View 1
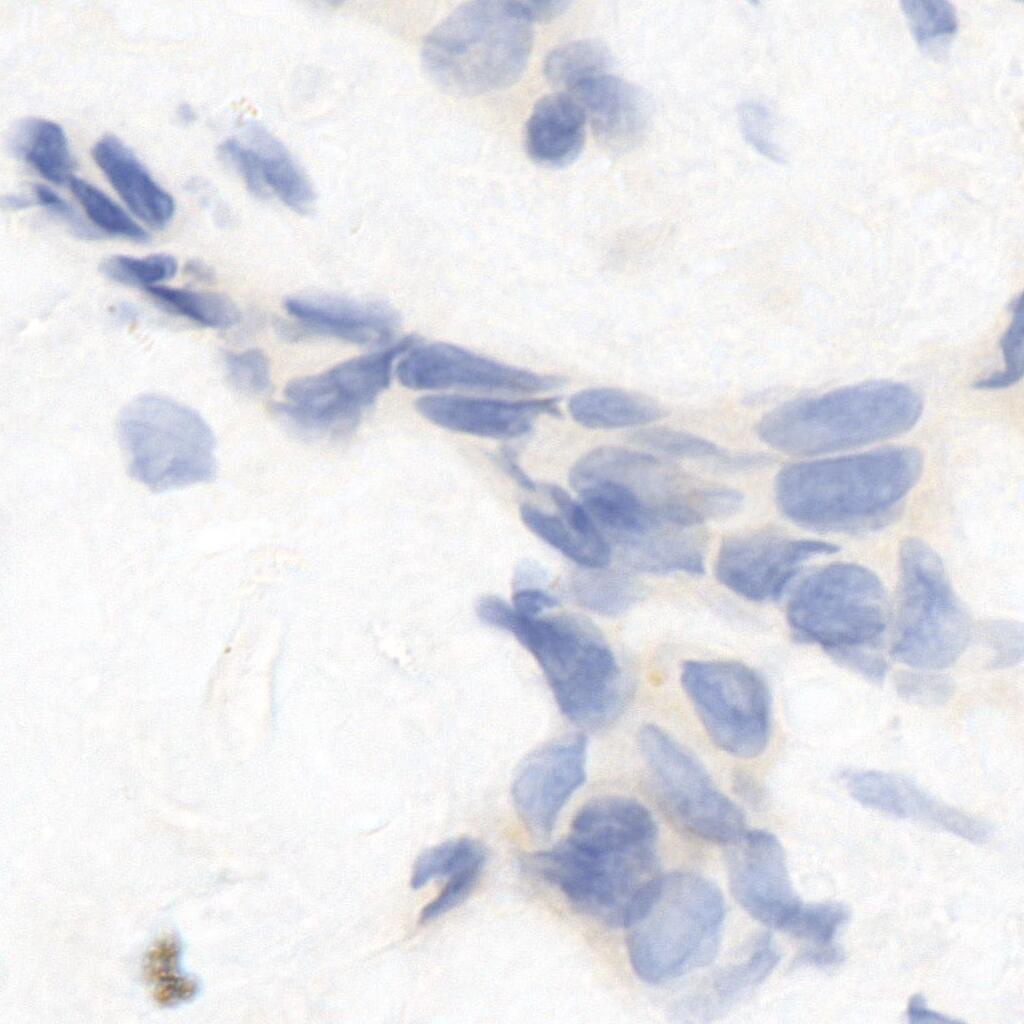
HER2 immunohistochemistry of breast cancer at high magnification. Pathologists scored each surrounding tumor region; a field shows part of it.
IHC score of the tumor region: 0, negative.
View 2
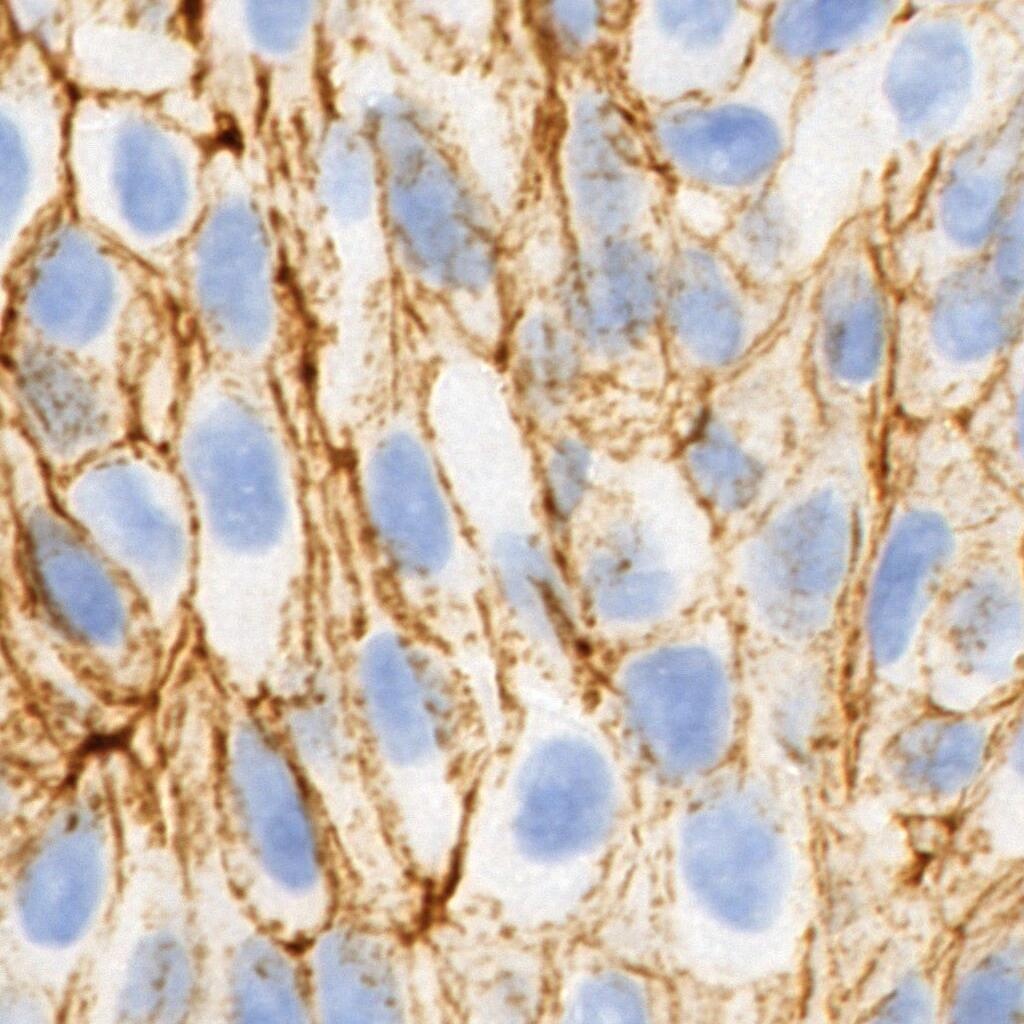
IHC score of the tumor region: 2+, equivocal.
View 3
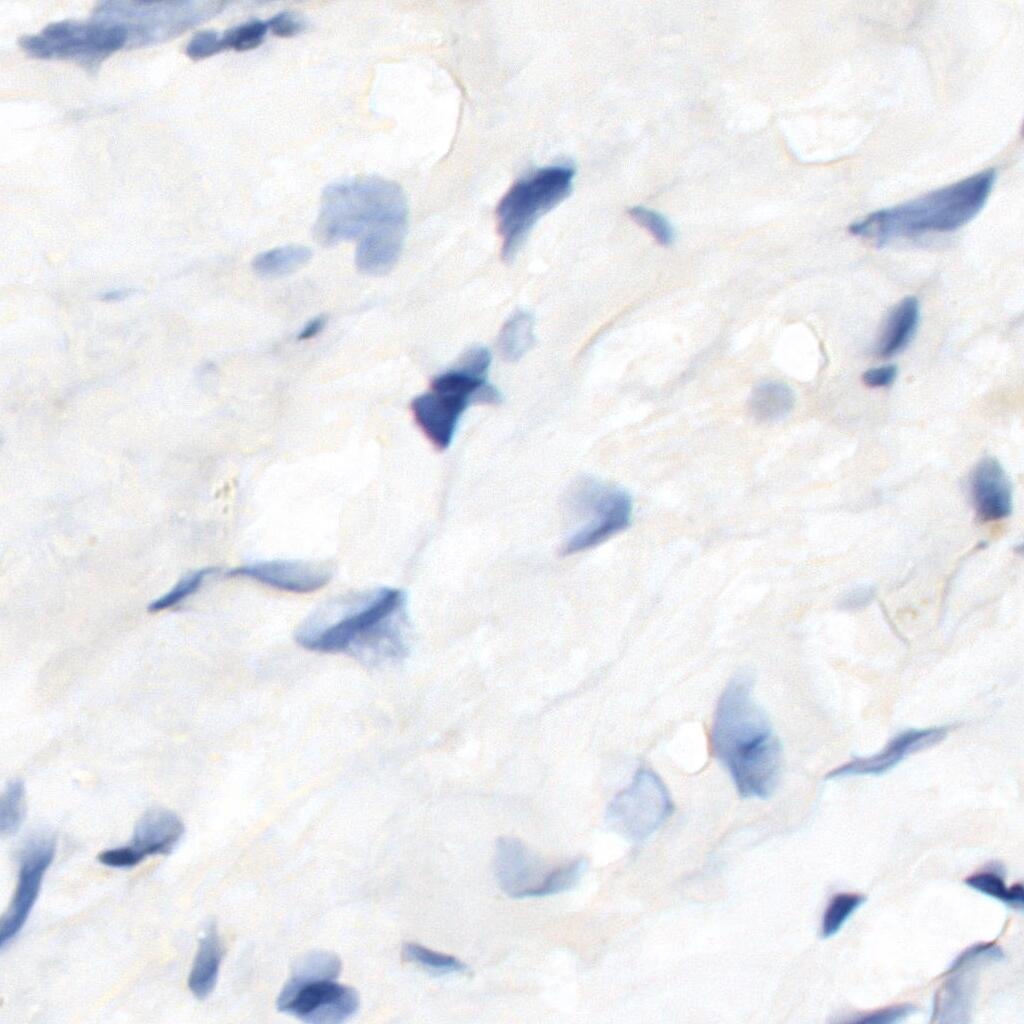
The region scores 0, which is negative.